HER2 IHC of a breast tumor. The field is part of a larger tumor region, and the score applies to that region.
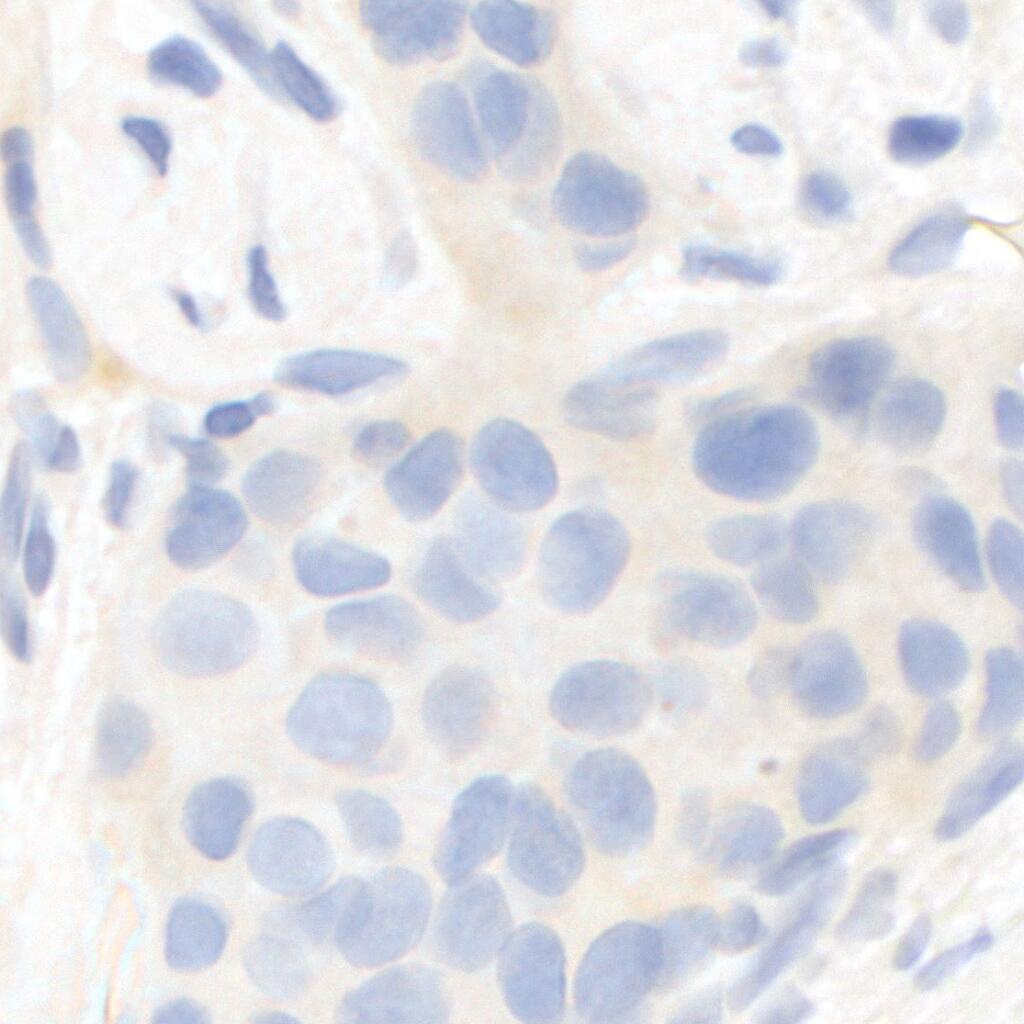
{"region_her2_score": "0", "interpretation": "negative"}